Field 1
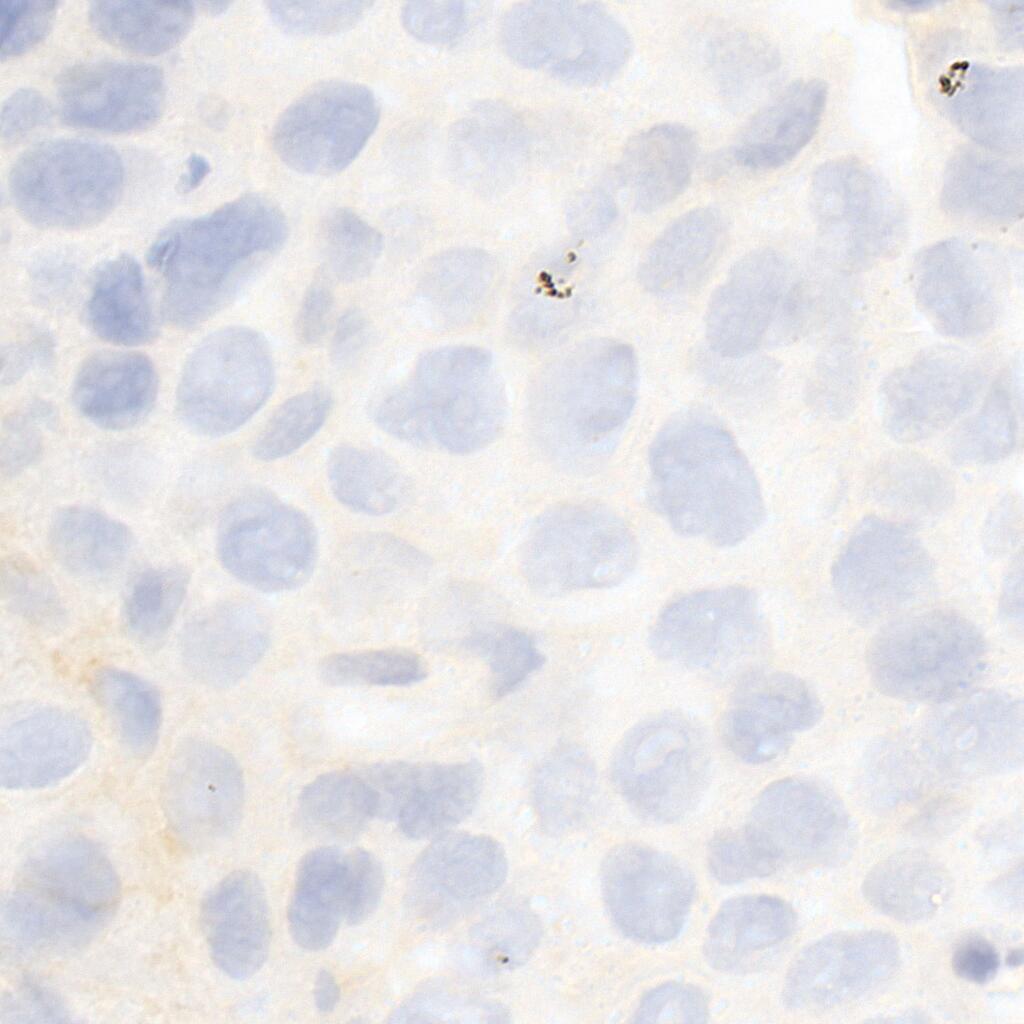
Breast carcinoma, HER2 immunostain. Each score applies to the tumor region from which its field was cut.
IHC score of the tumor region: 0
Interpretation: negative
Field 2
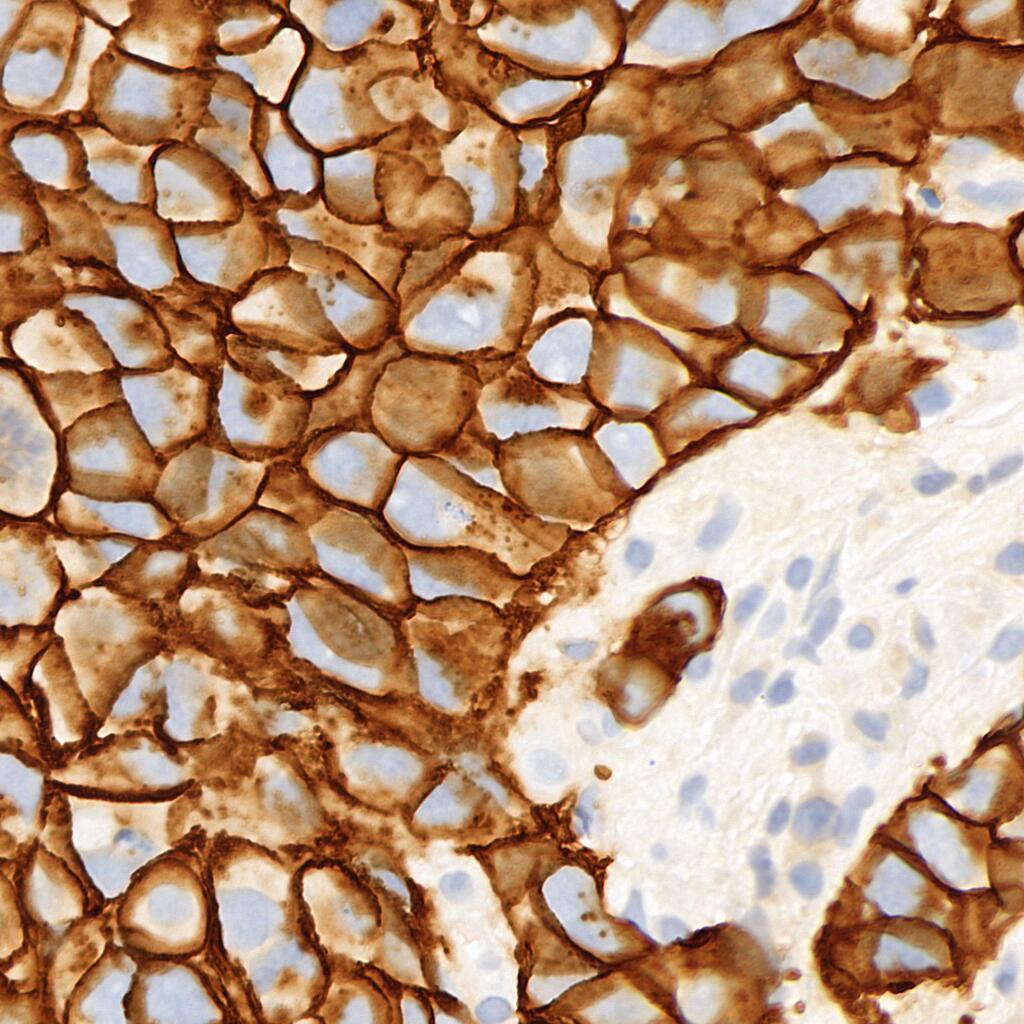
Region's HER2 IHC score: 3+
Interpretation: positive
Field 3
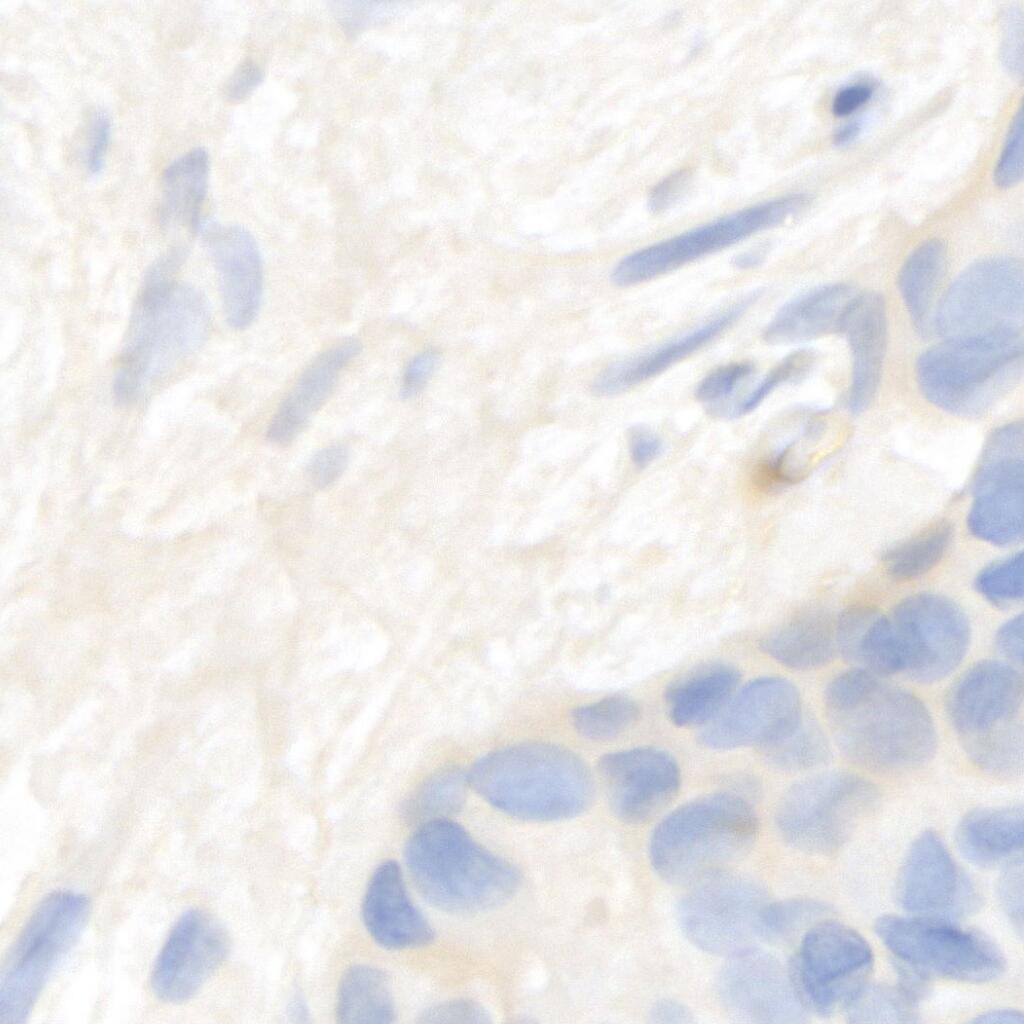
Region's HER2 IHC score: 0
Interpretation: negative
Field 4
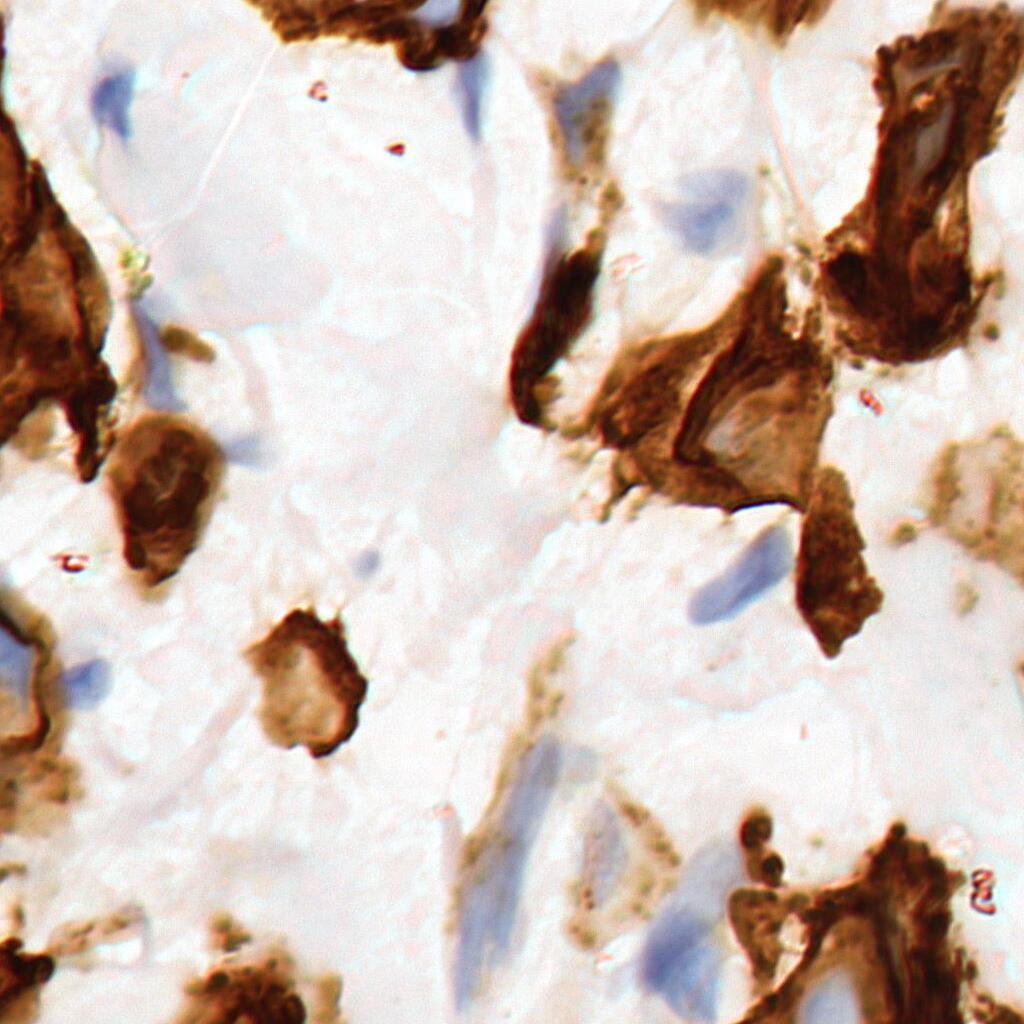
IHC score of the tumor region: 3+
Interpretation: positive